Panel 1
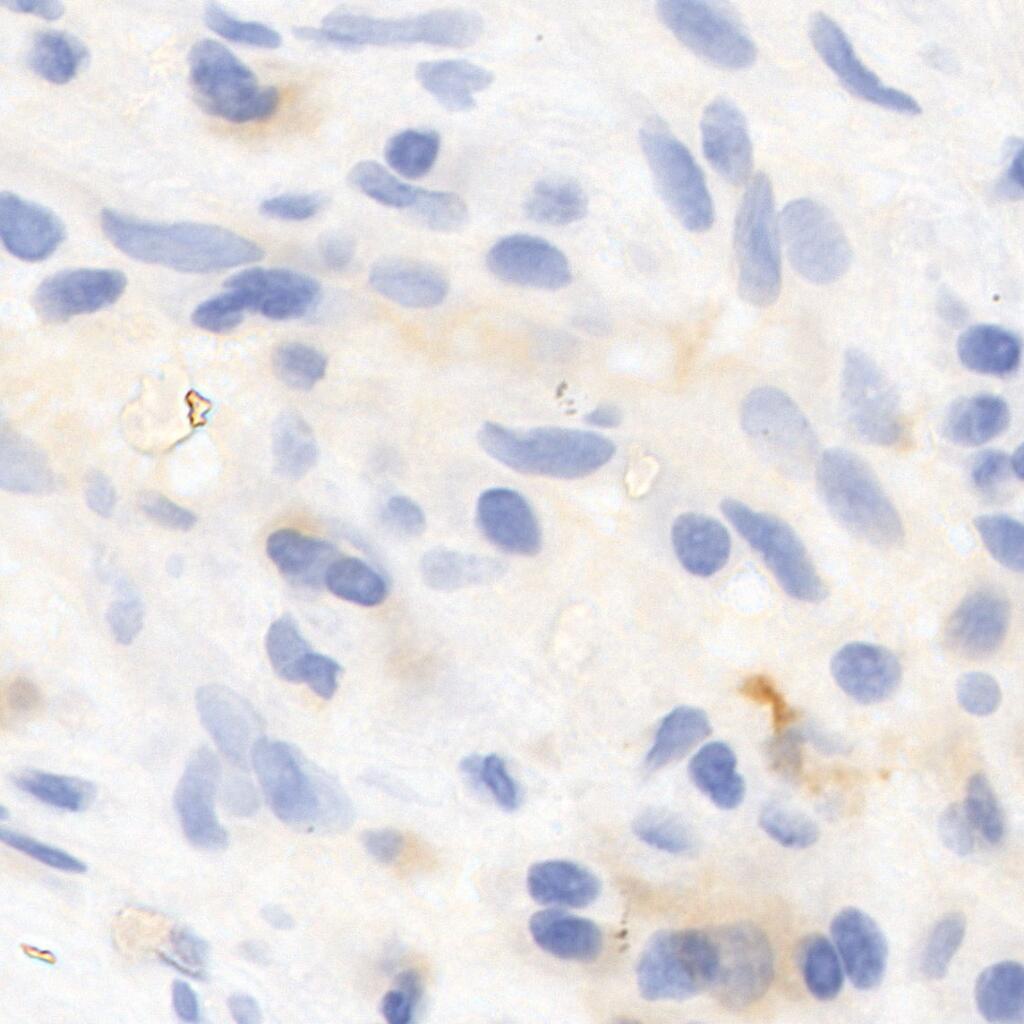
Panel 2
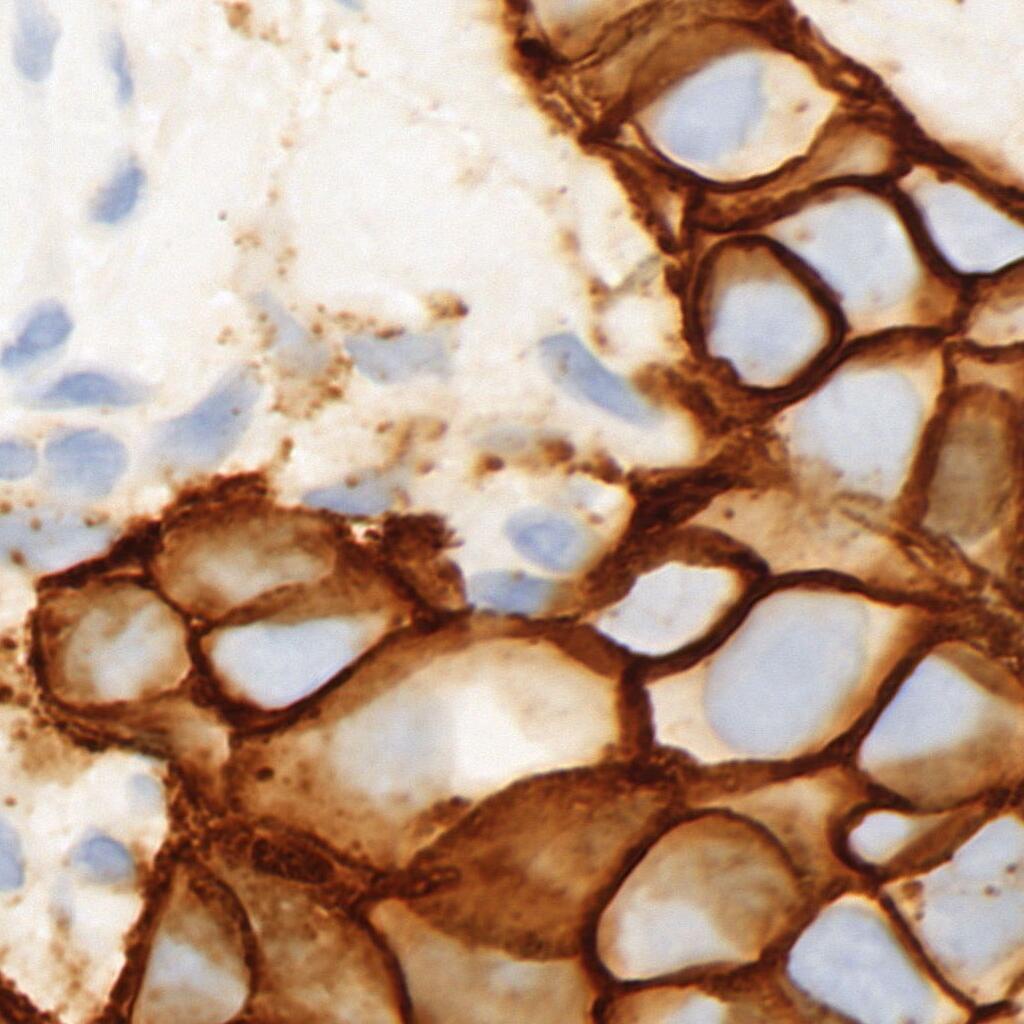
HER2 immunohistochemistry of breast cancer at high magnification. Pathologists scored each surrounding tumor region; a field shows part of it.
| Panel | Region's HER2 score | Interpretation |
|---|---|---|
| 1 | 0 | negative |
| 2 | 3+ | positive |